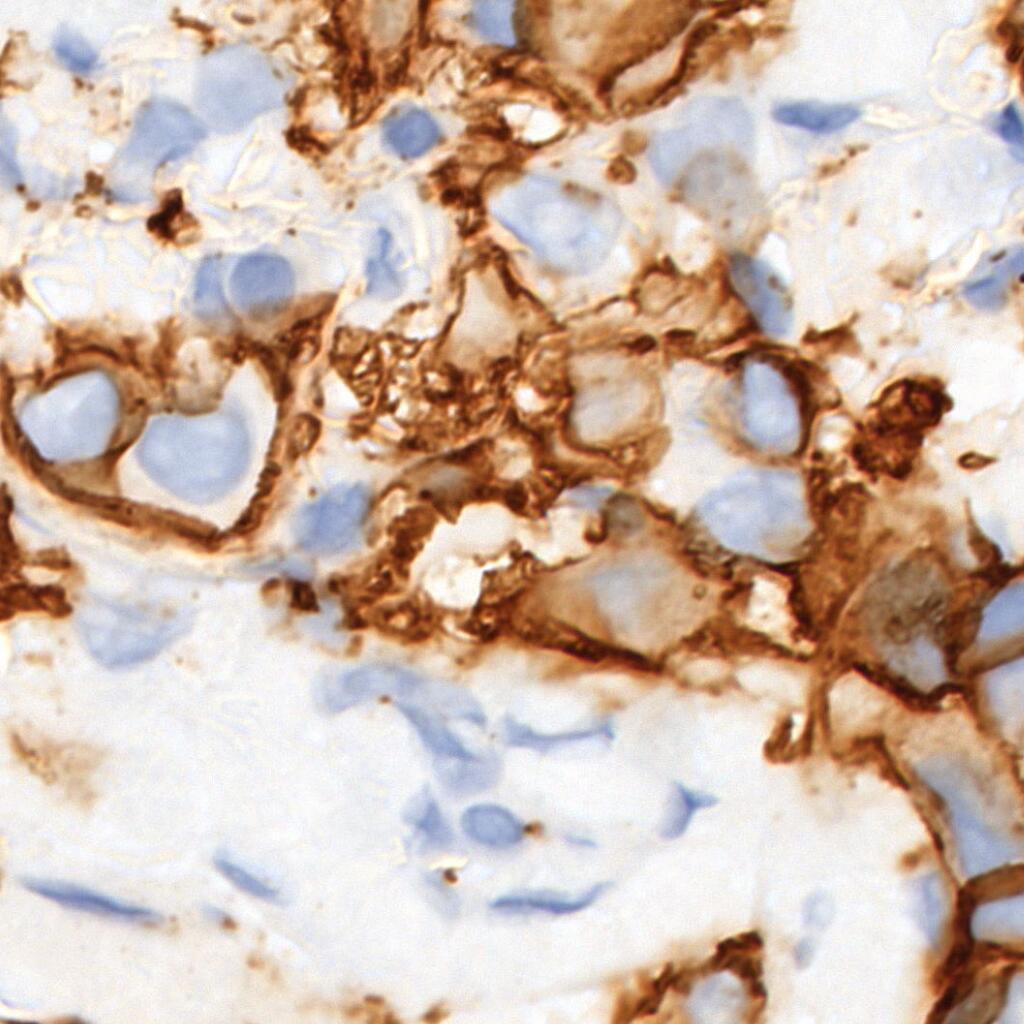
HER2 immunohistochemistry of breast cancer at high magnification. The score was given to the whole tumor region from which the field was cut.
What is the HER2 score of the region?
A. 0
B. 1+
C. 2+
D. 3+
D. 3+